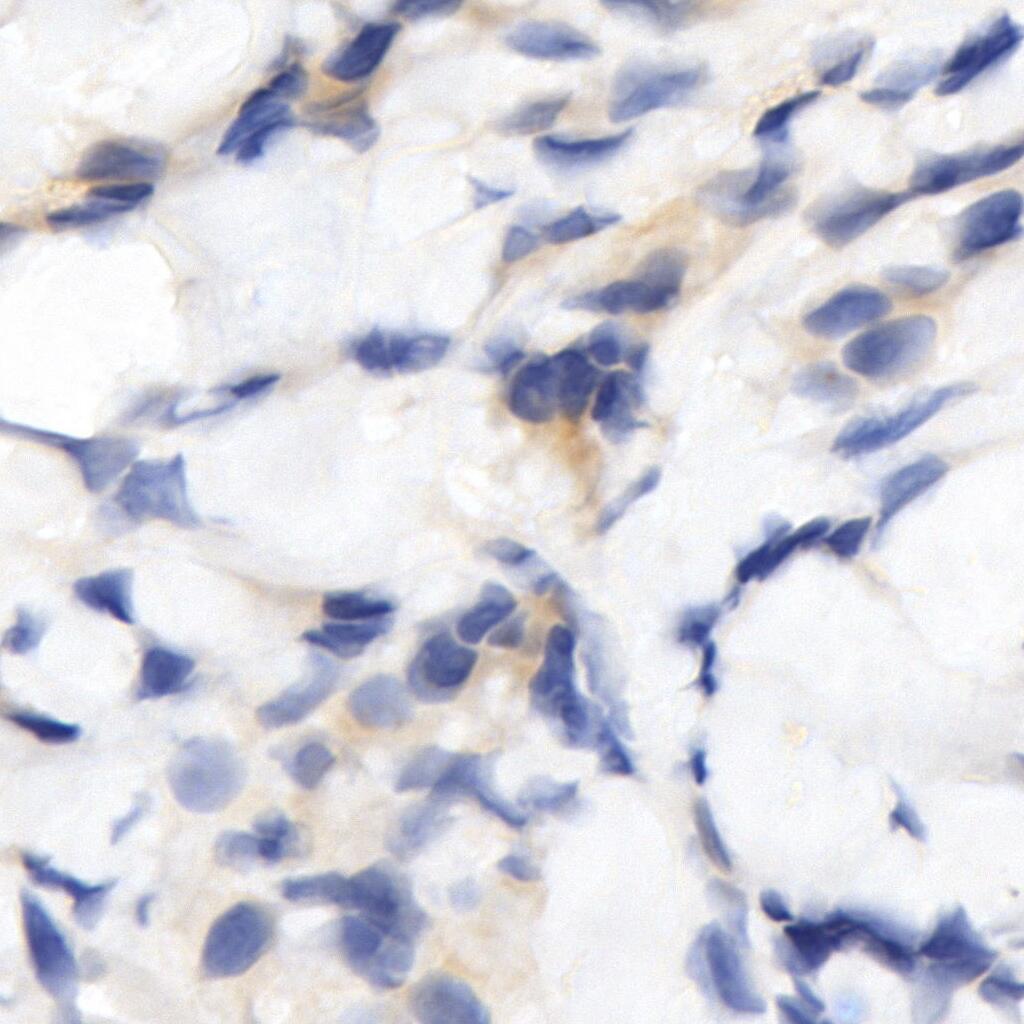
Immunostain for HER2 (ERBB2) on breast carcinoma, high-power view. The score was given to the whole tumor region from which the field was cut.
HER2 score of the region: 0
Interpretation: negative